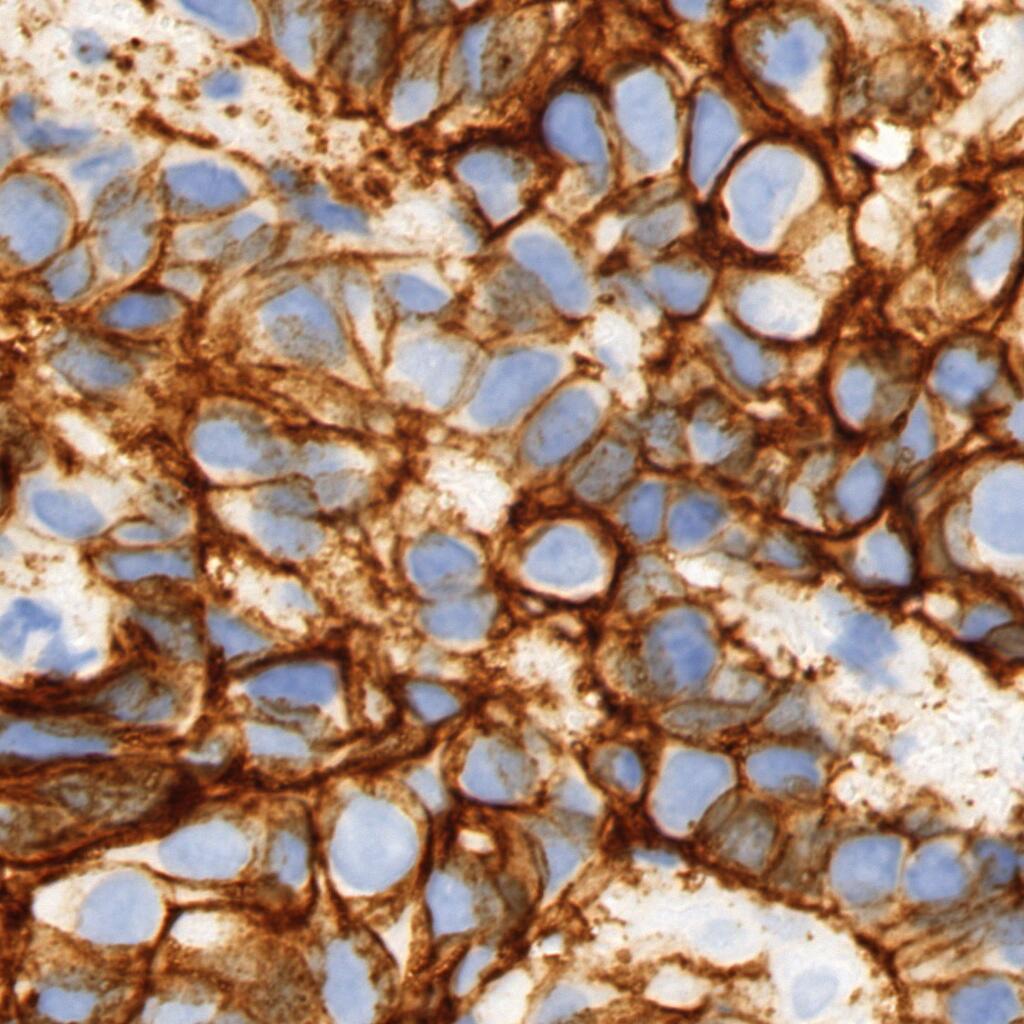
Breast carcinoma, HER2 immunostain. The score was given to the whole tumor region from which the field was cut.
{"region_her2_score": "3+", "interpretation": "positive"}